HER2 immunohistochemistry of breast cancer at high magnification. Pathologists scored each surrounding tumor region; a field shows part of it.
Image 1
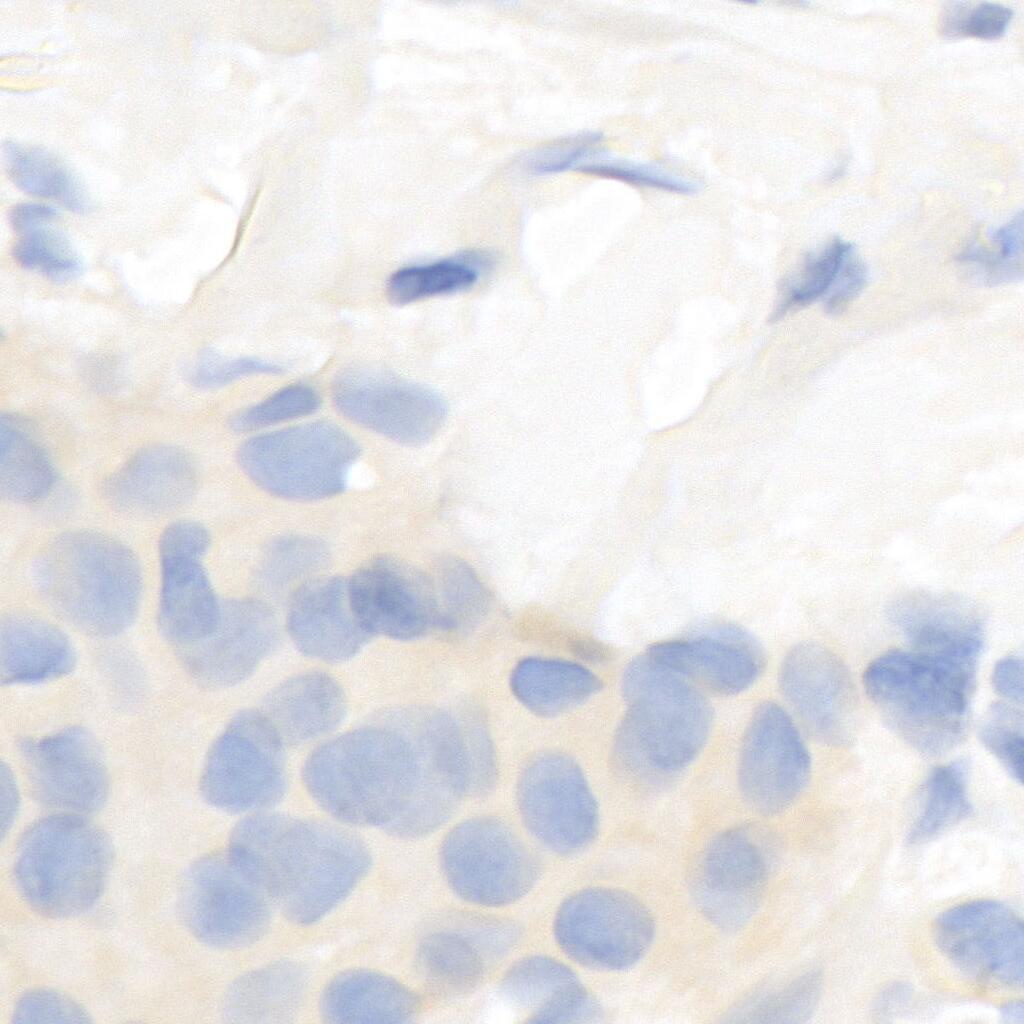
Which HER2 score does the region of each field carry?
HER2 score of the region: 0, negative. One field does not decide a patient's score, which is read over all tumor cells in the specimen.
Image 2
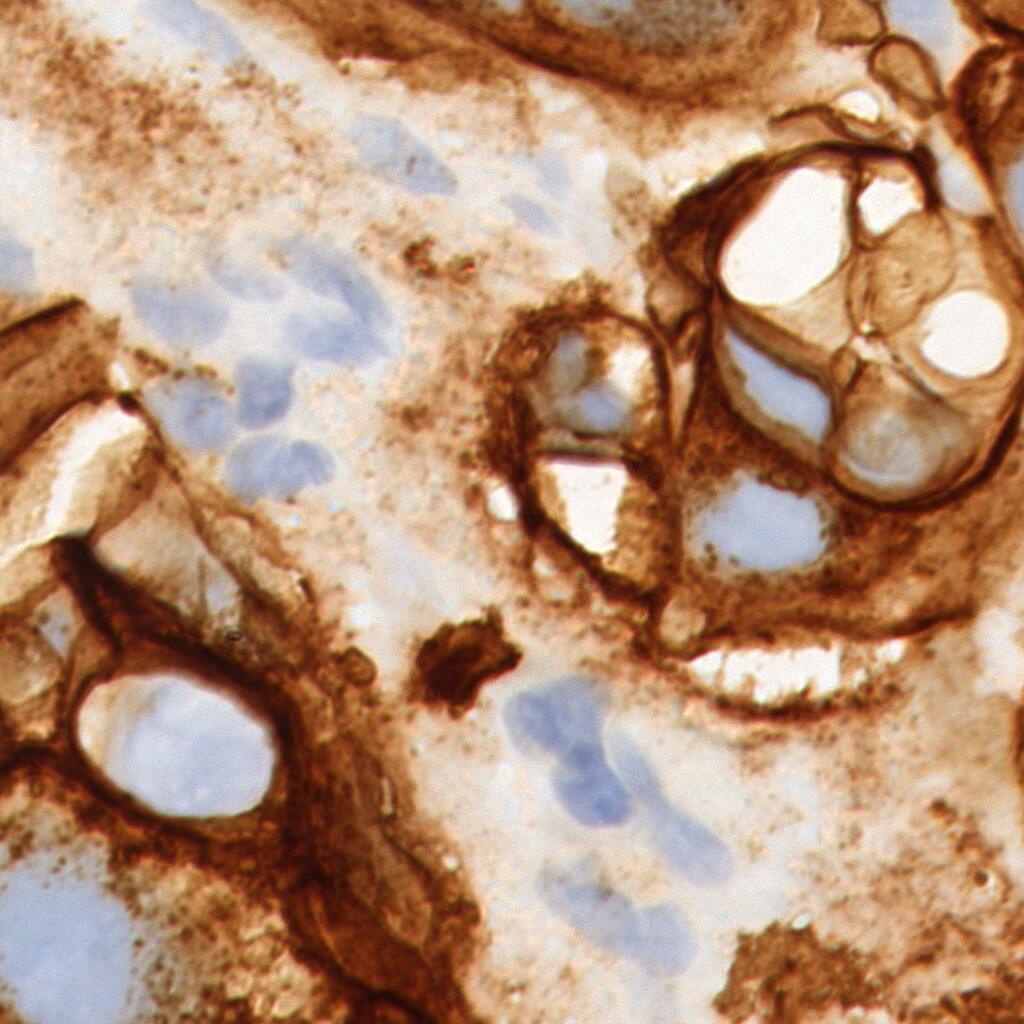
HER2 score of the region: 3+ (positive).
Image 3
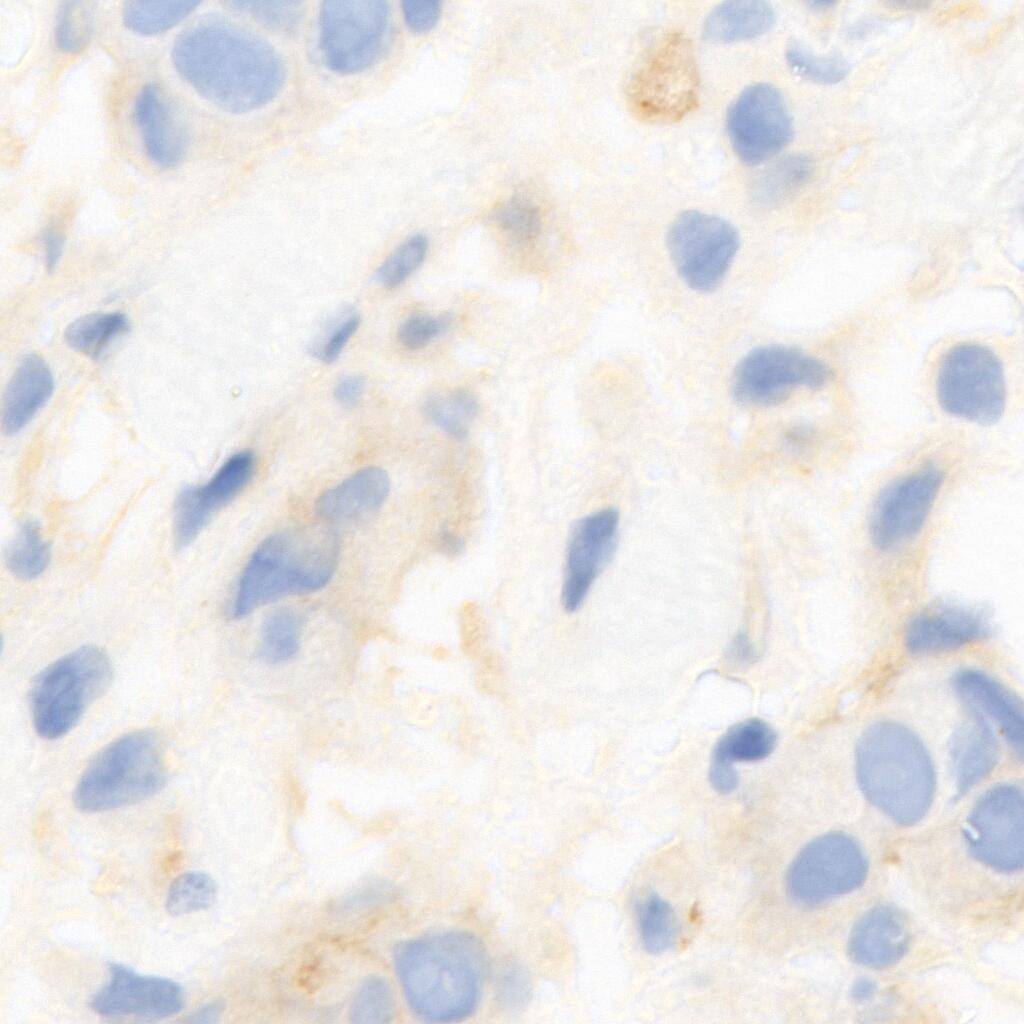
The region scores 1+, which is negative.
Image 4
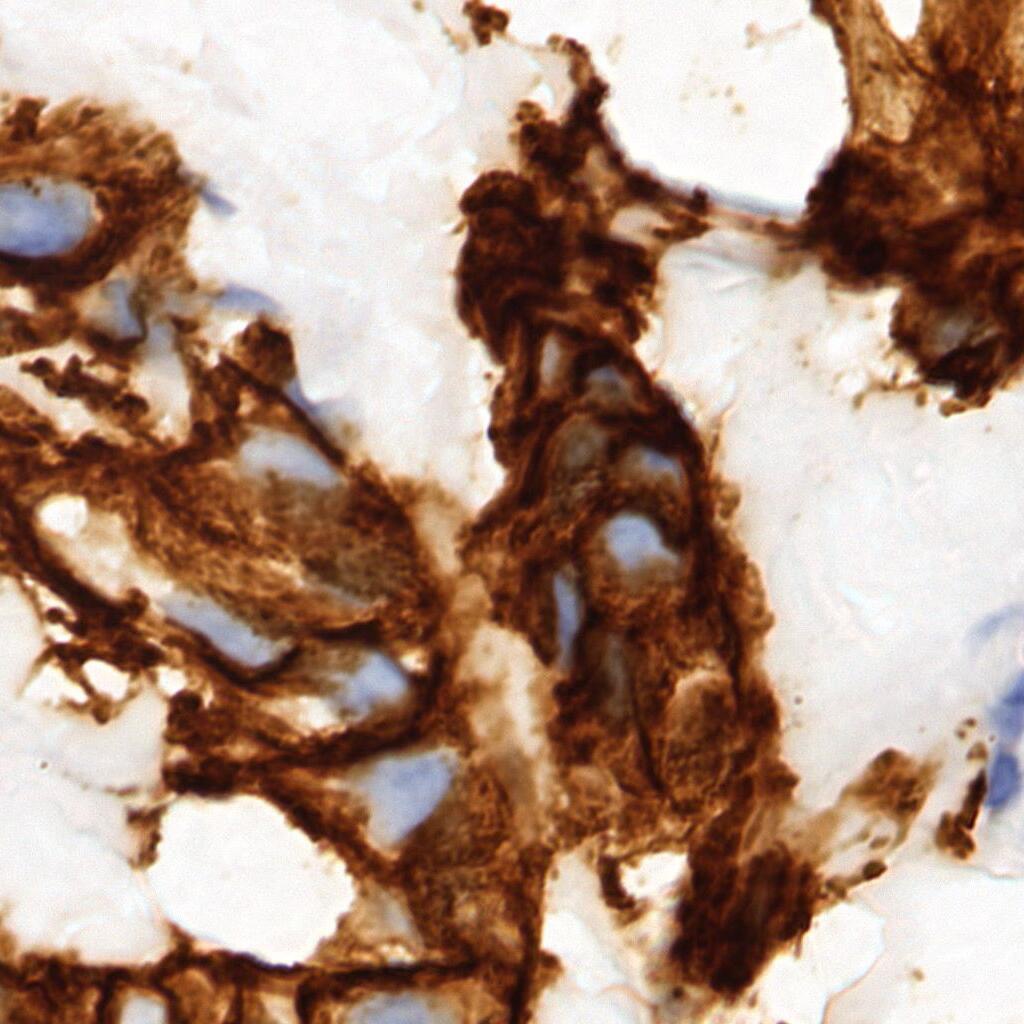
Region's HER2 IHC score: 3+, positive. This score means intense, complete circumferential membrane staining in over 10% of tumor cells.